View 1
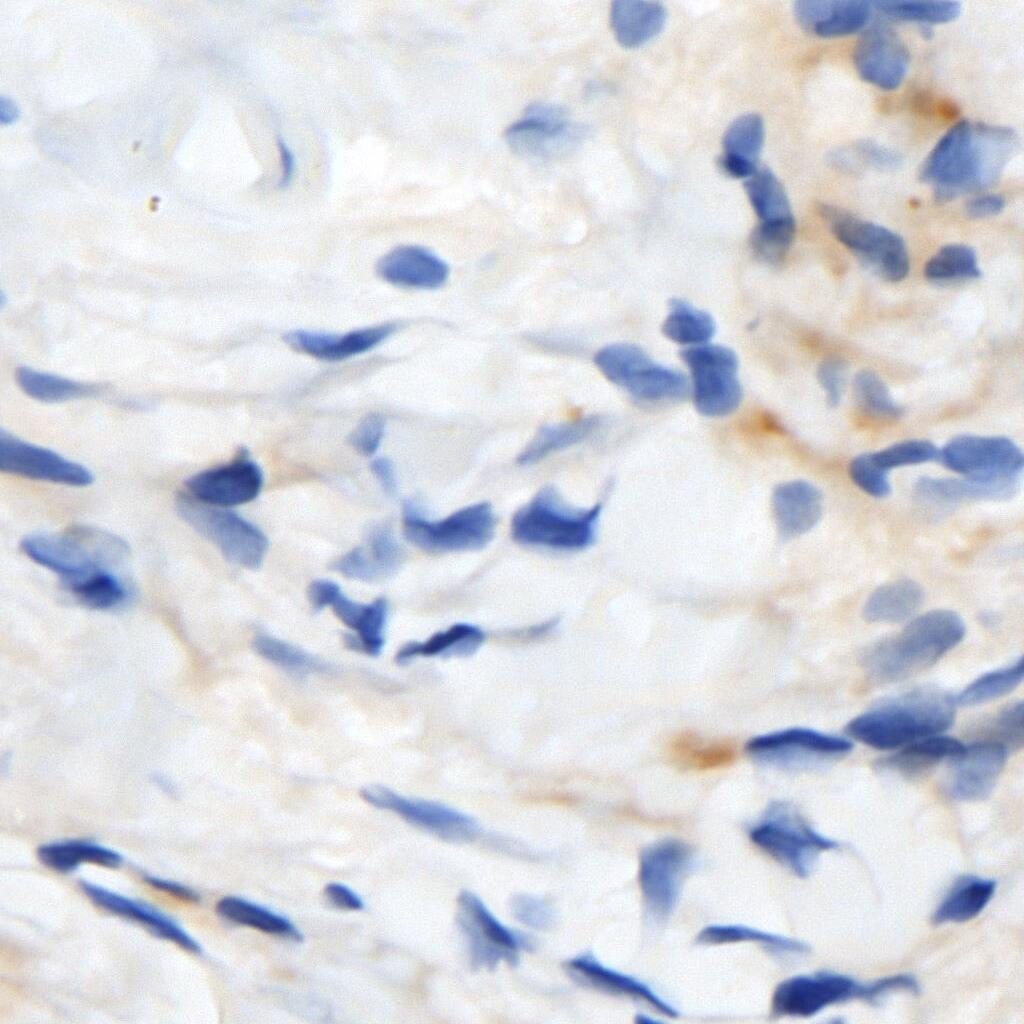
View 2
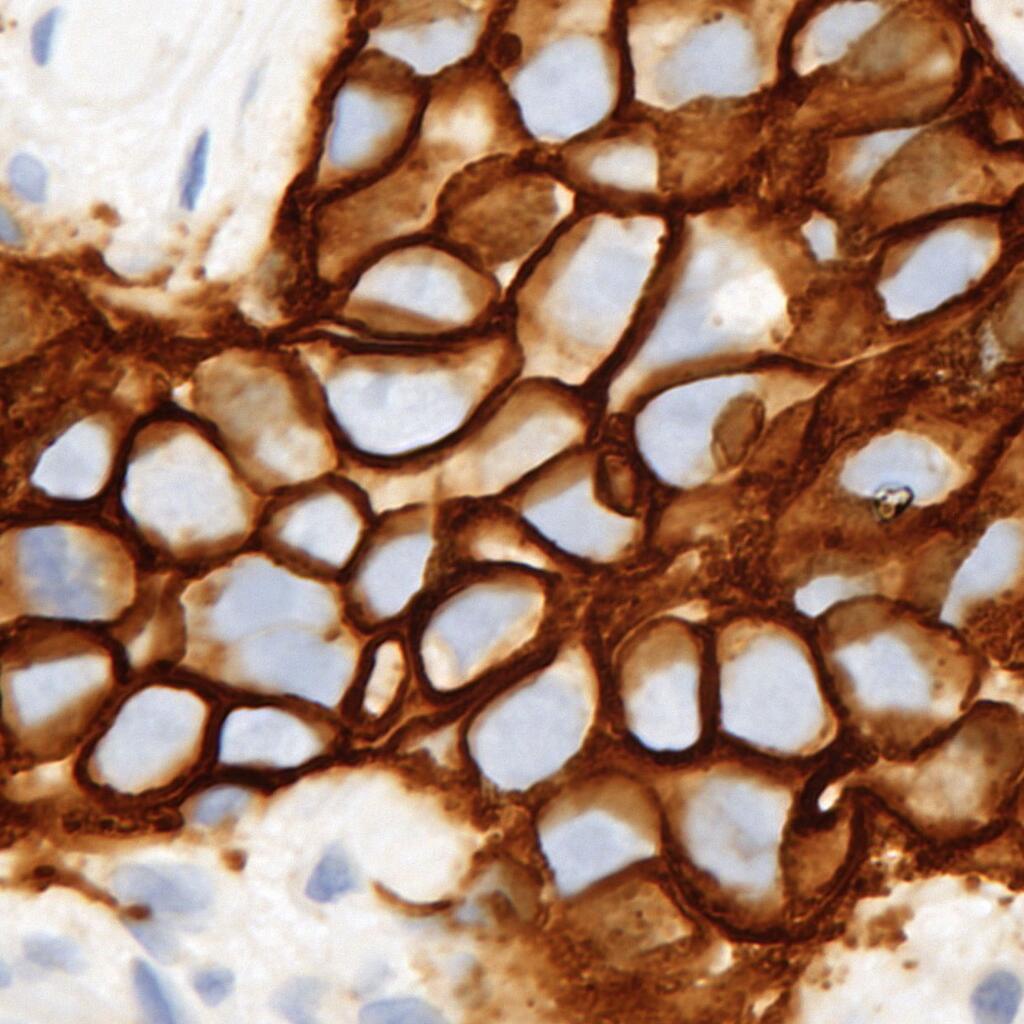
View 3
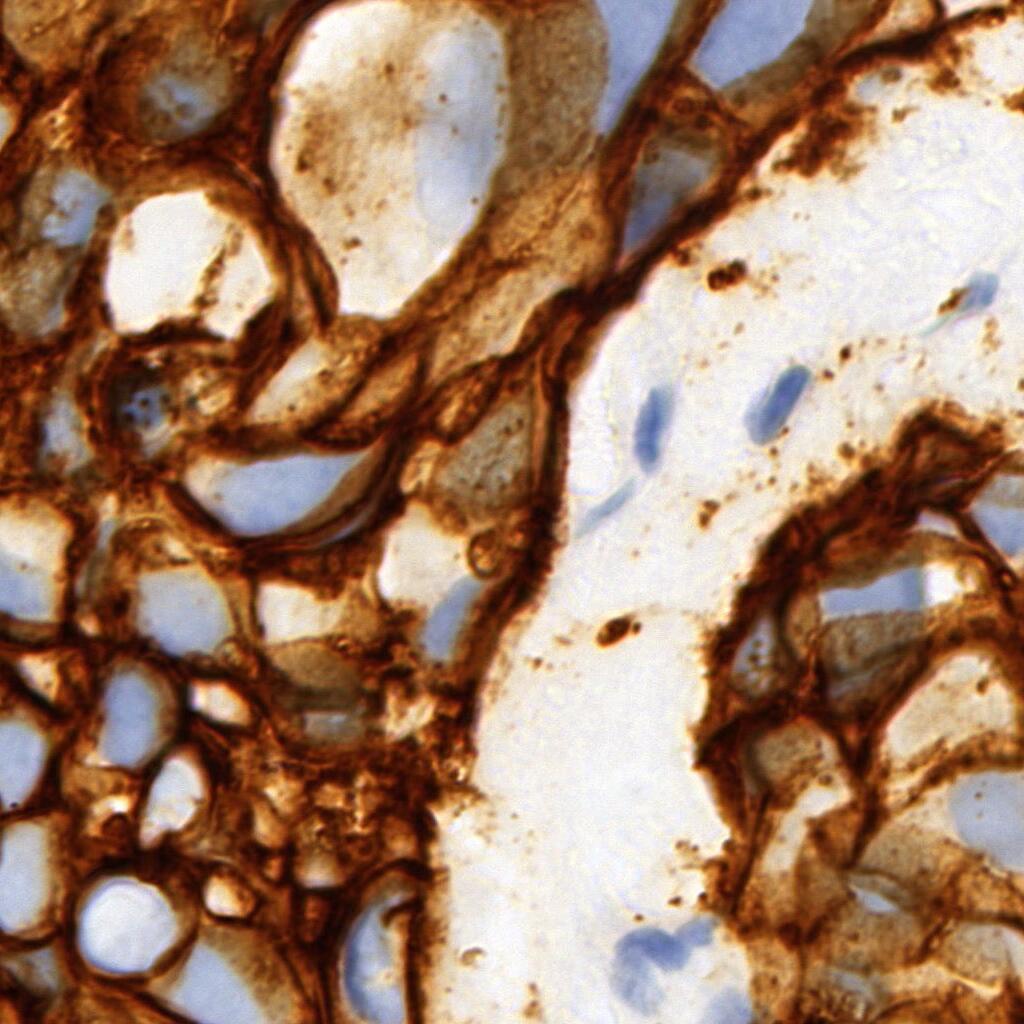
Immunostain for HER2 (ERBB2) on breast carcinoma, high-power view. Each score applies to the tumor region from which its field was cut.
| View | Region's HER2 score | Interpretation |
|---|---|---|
| 1 | 0 | negative |
| 2 | 3+ | positive |
| 3 | 3+ | positive |